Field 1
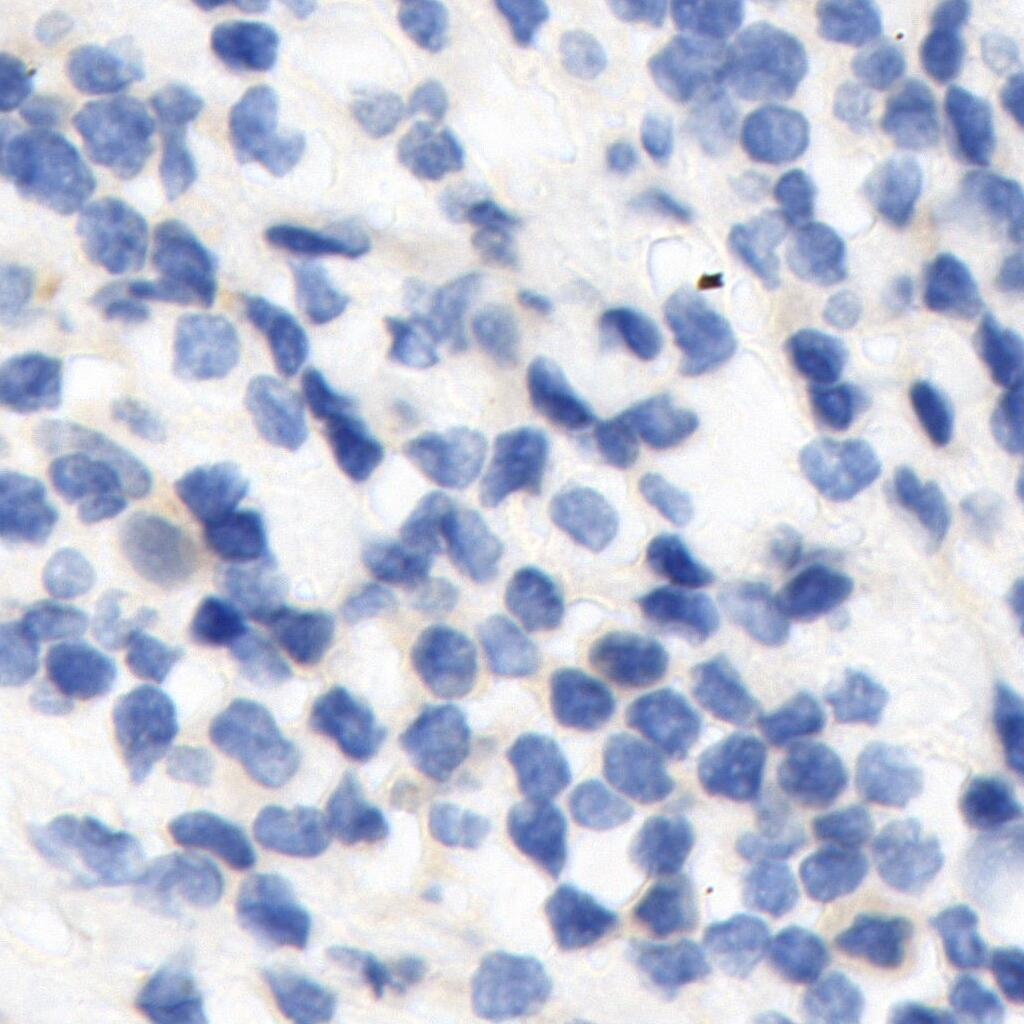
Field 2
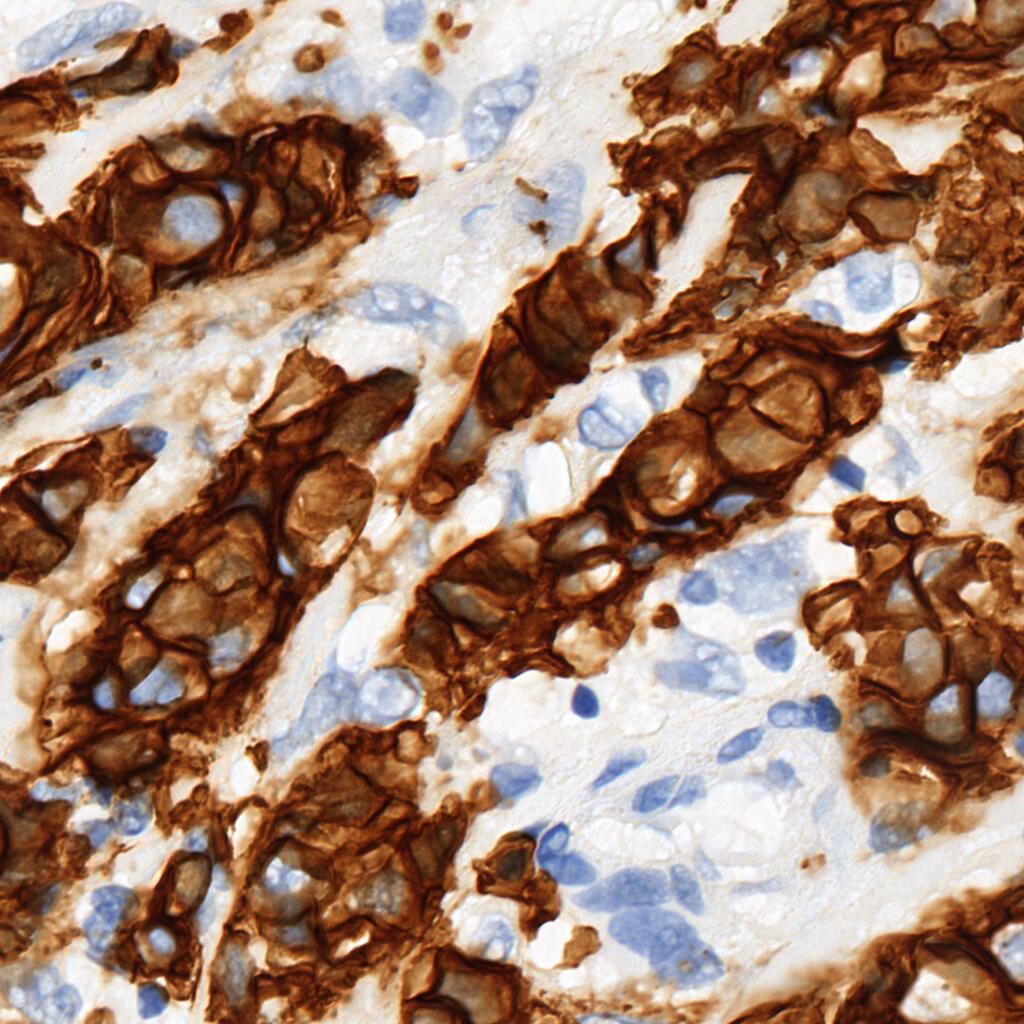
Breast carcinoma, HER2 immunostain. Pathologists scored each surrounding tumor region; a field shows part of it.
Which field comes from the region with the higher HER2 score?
The region of Field 2 (3+) scores higher than the region of Field 1 (0).
Field 1: negative.
Field 2: positive.